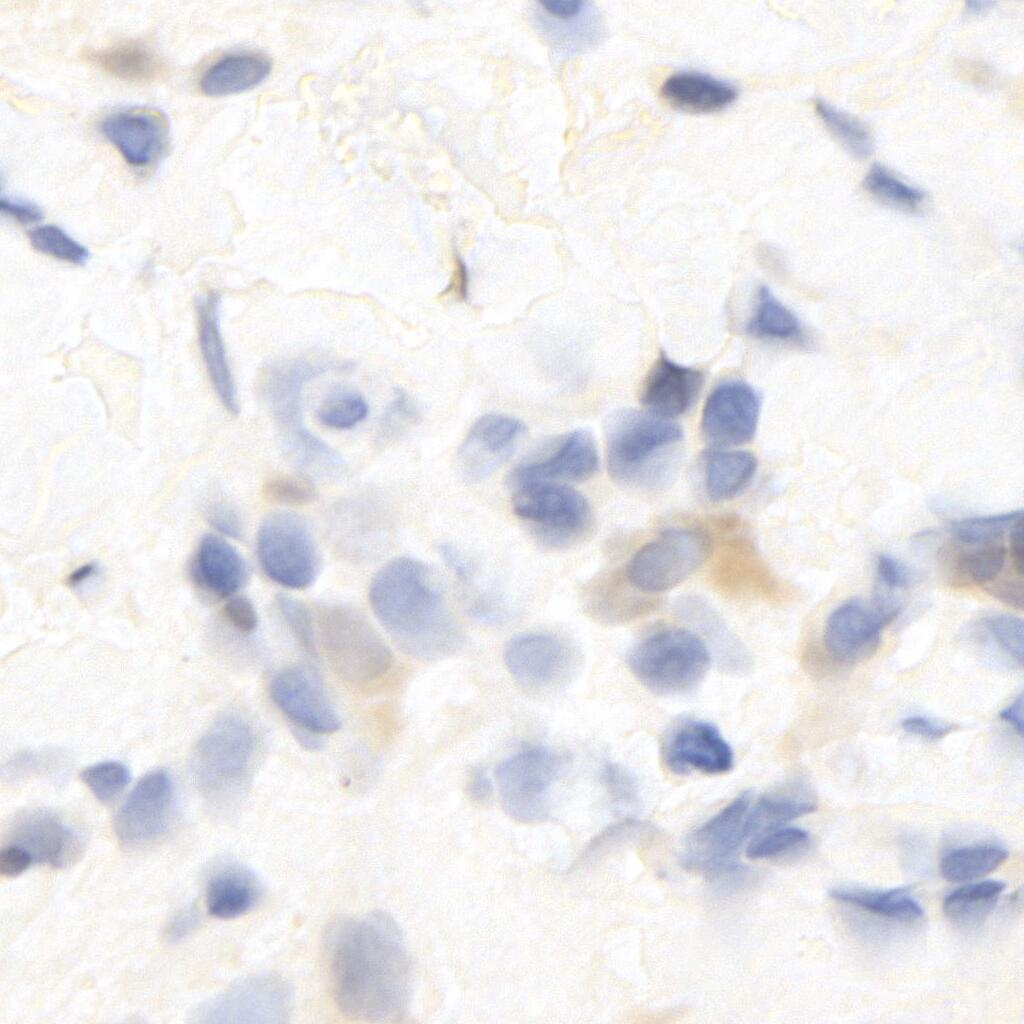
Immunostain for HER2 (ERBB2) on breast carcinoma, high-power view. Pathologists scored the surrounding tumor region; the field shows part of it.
Region's HER2 IHC score: 0
Interpretation: negative